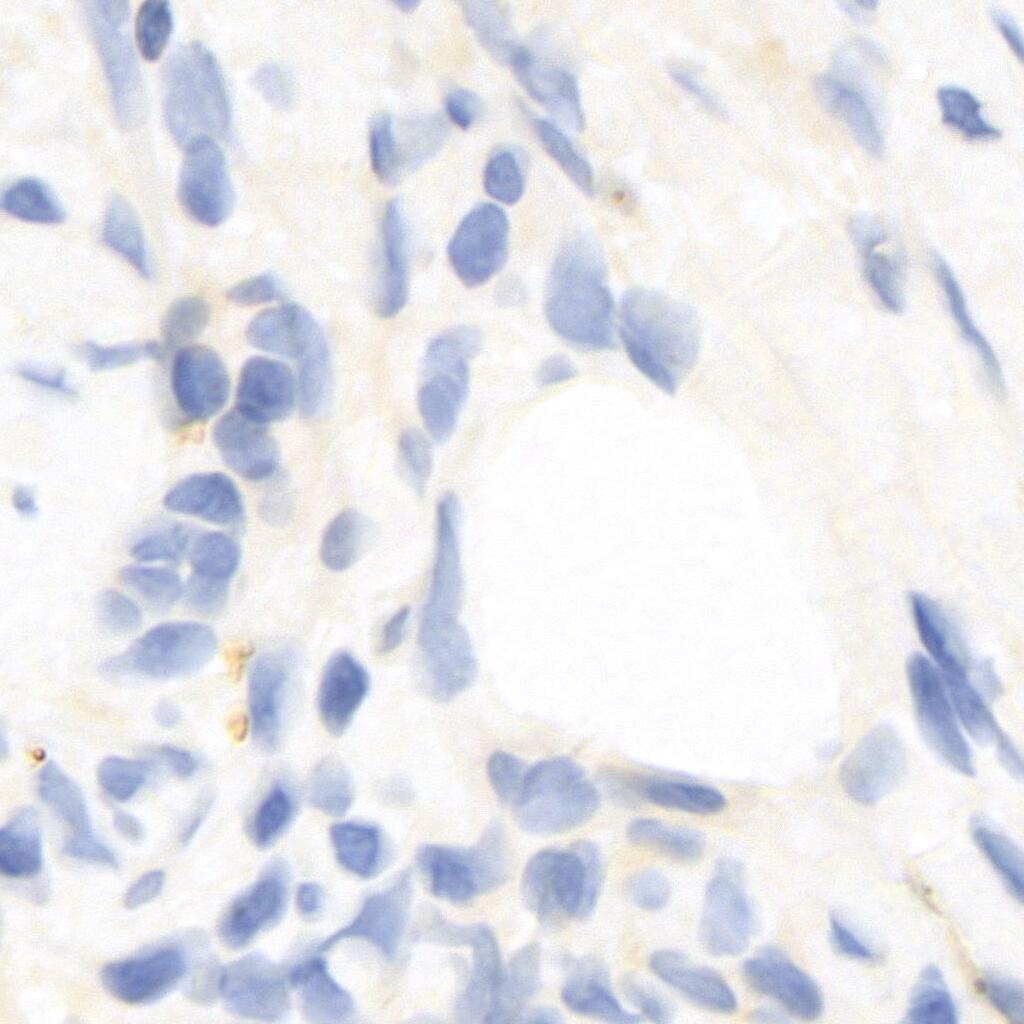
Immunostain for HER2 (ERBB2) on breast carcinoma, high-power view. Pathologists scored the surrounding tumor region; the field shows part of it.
IHC score of the tumor region: 0, negative.